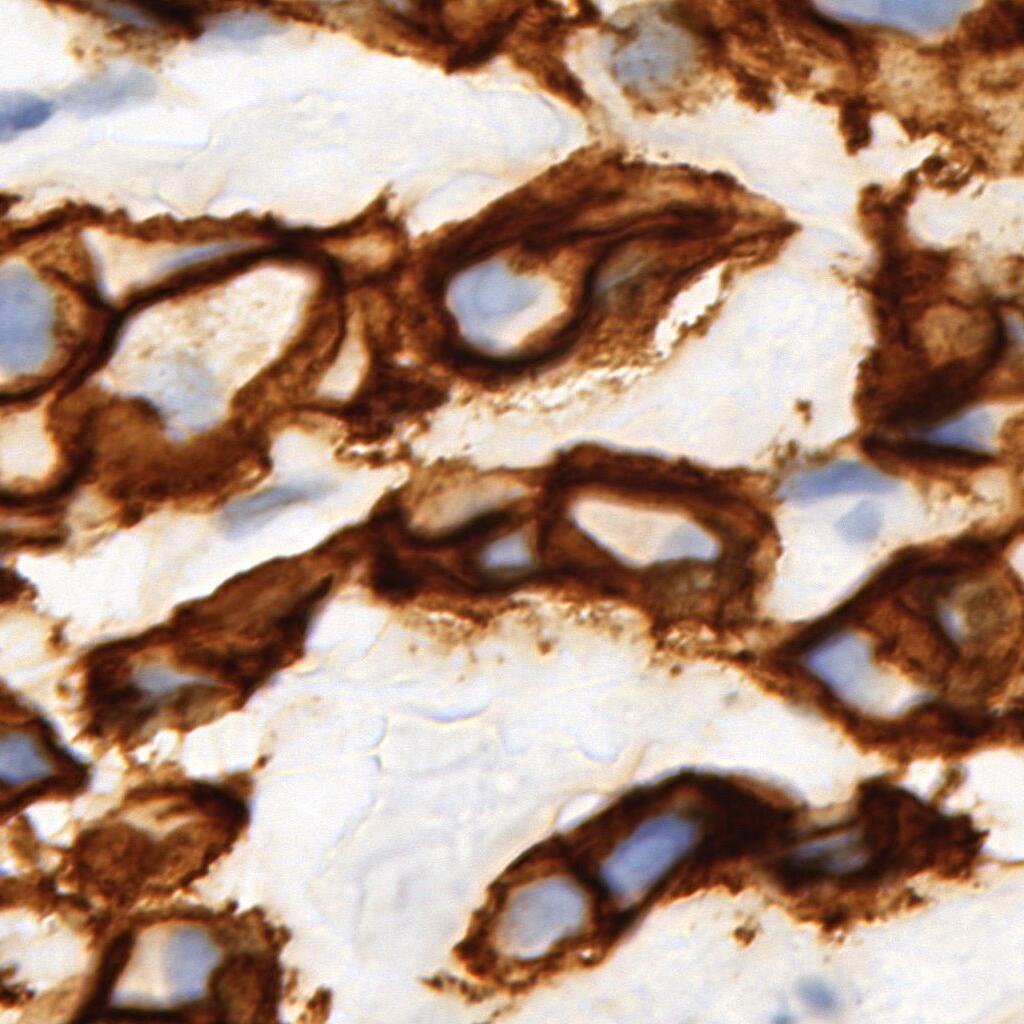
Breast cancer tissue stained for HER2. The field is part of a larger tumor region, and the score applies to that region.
Region's HER2 IHC score: 3+
Interpretation: positive